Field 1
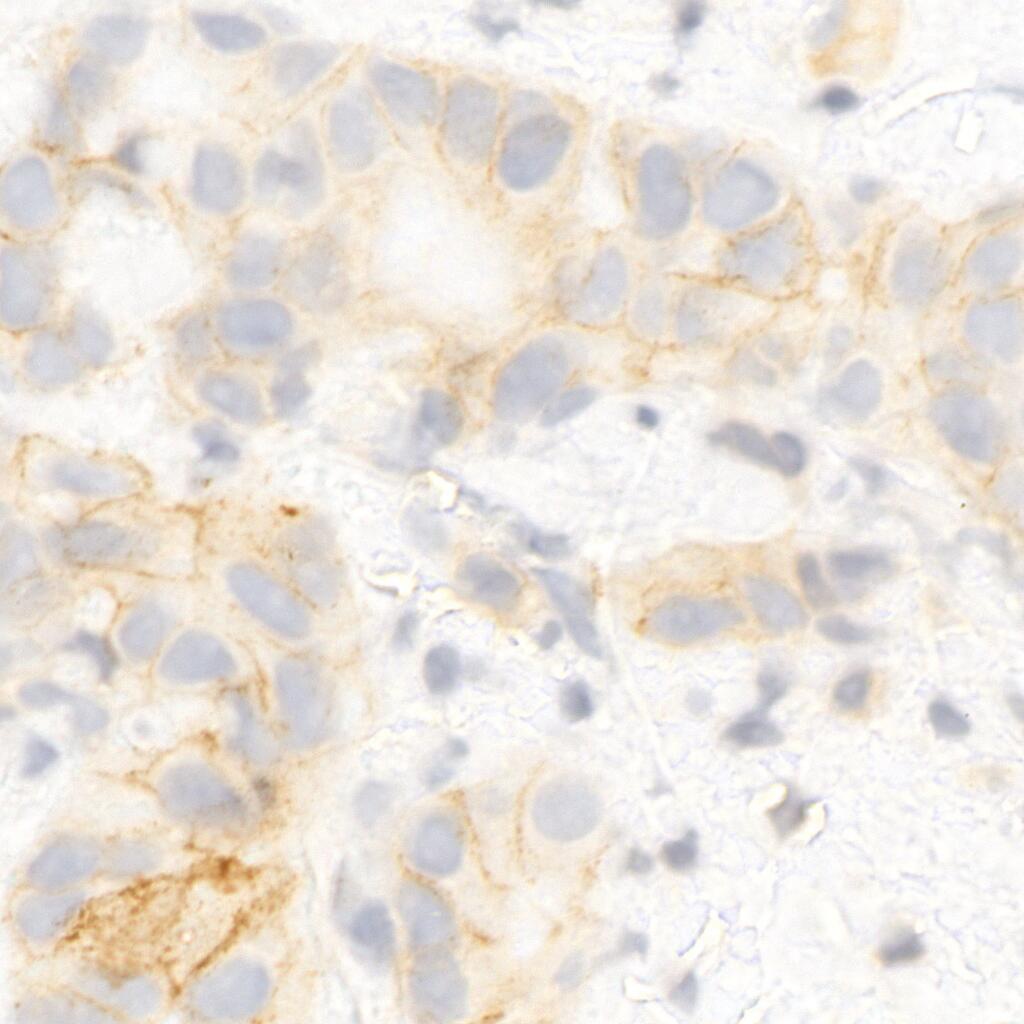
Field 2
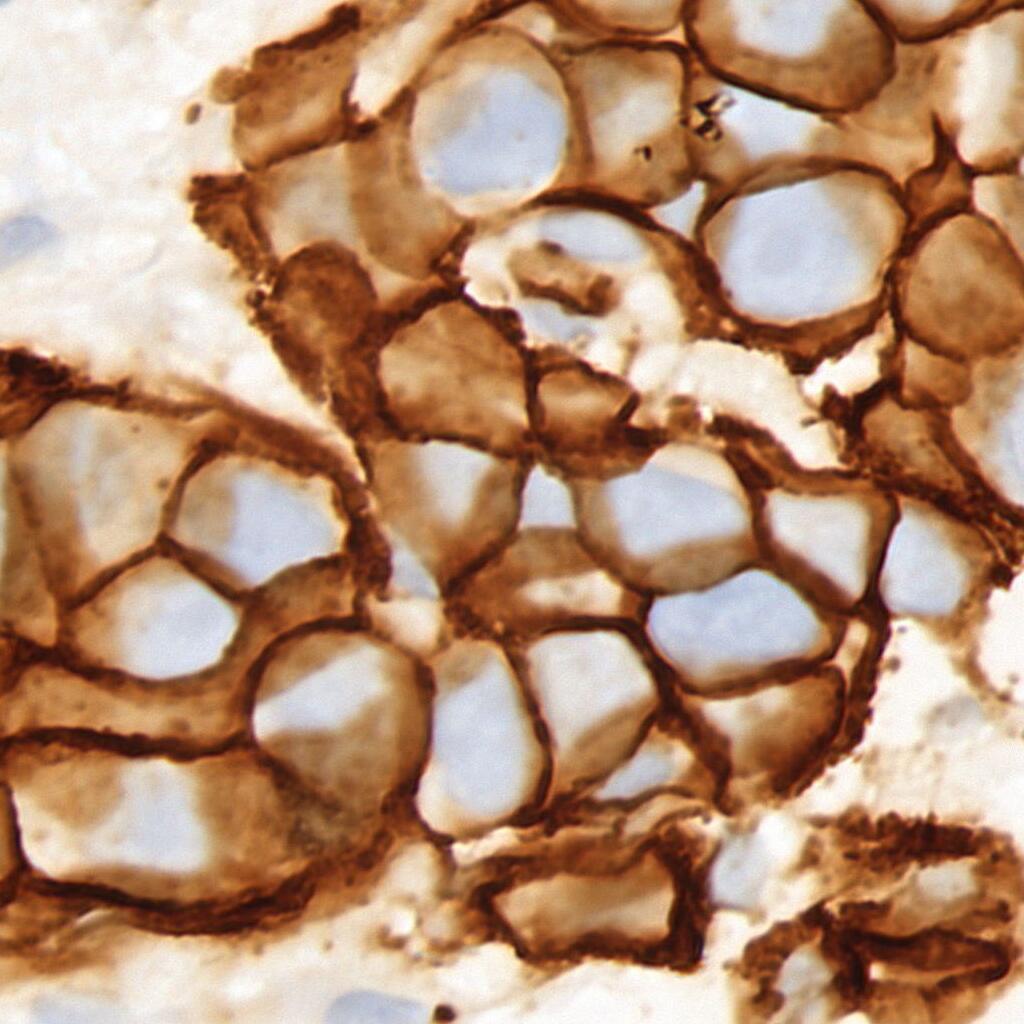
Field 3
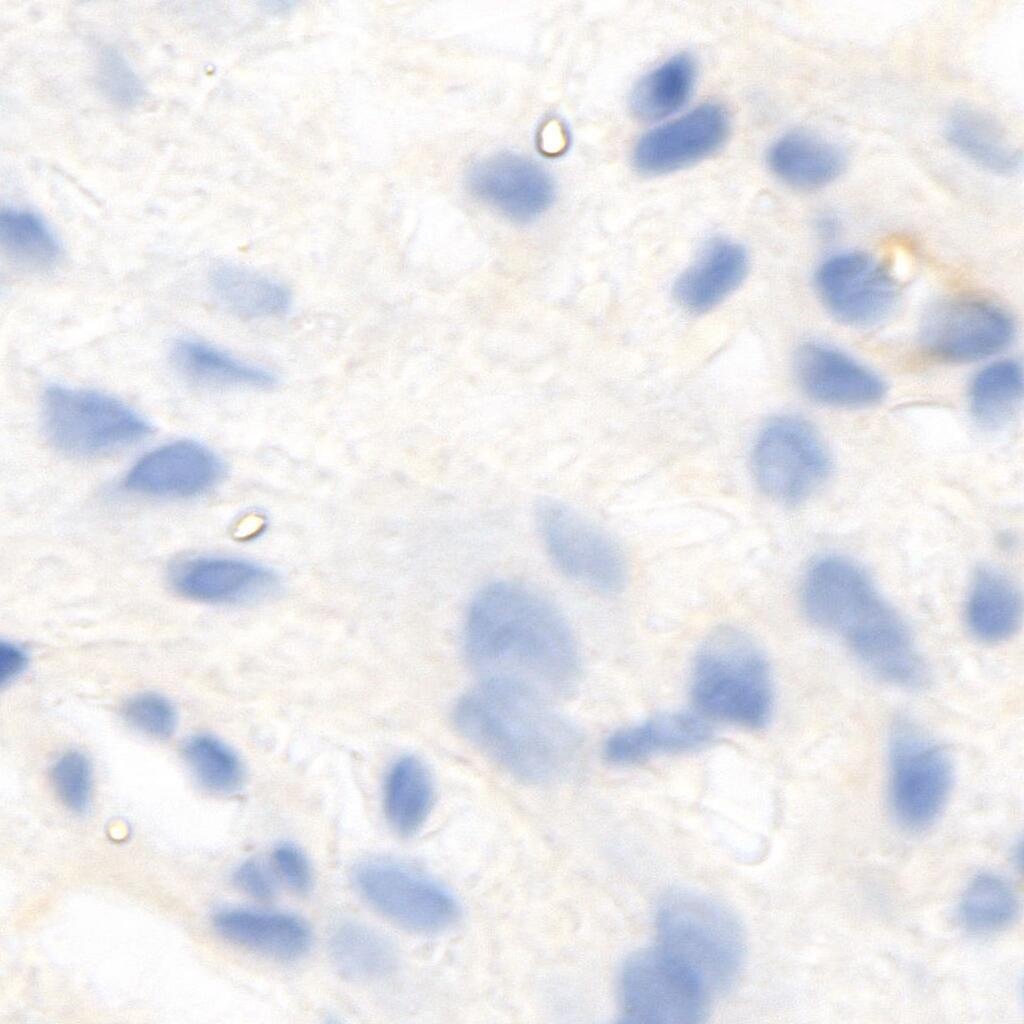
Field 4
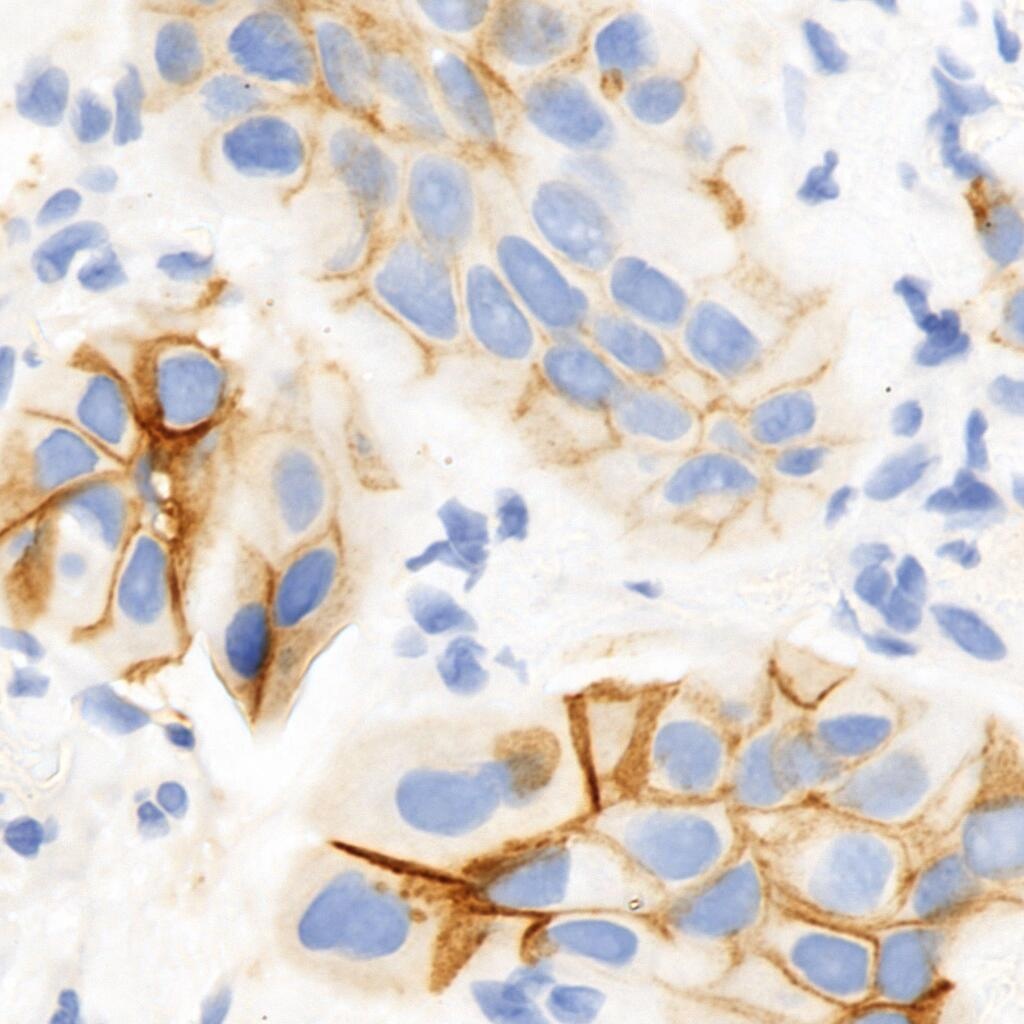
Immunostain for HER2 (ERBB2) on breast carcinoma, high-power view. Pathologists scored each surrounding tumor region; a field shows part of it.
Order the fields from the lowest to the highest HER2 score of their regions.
Field 3 (0), Field 1 (1+), Field 4 (2+), Field 2 (3+).
Field 1: negative.
Field 2: positive.
Field 3: negative.
Field 4: equivocal.